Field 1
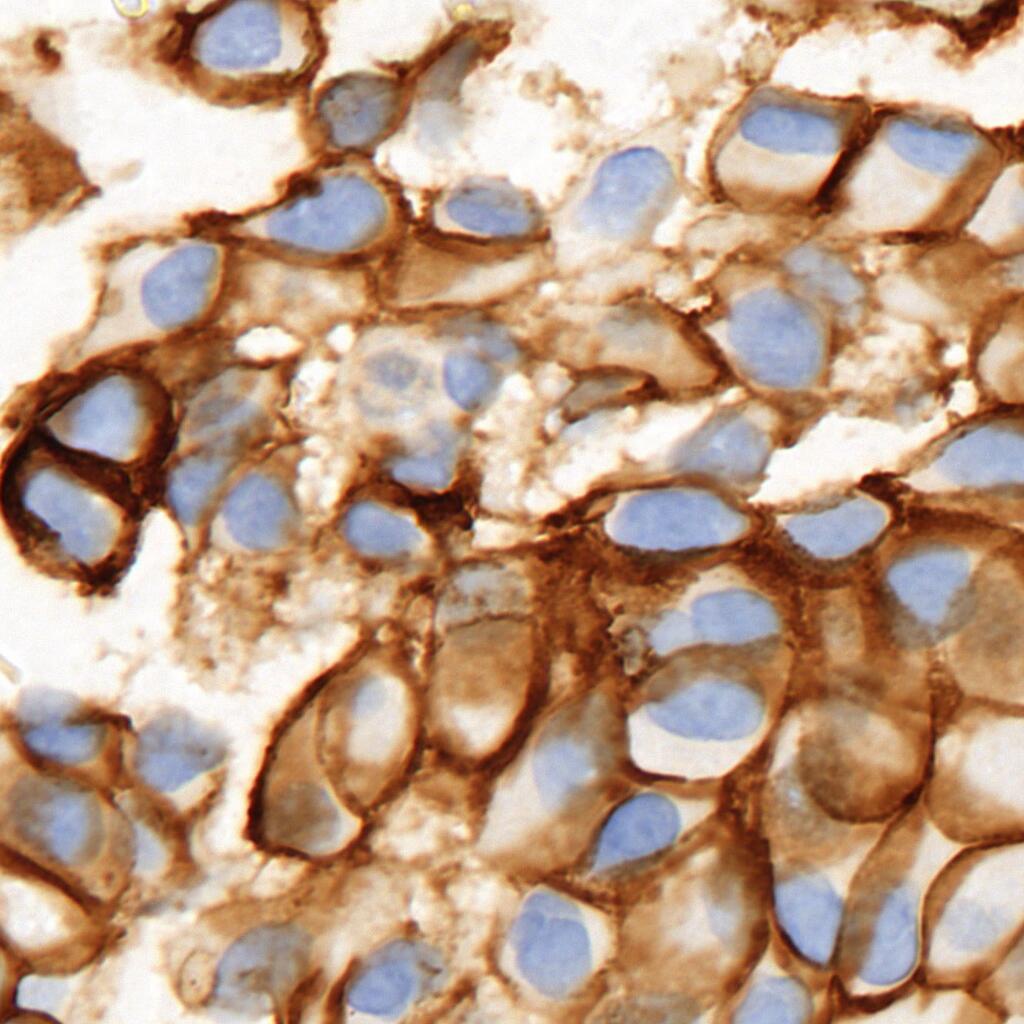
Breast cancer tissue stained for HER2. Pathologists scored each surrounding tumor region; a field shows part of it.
{"region_her2_score": "3+", "interpretation": "positive"}
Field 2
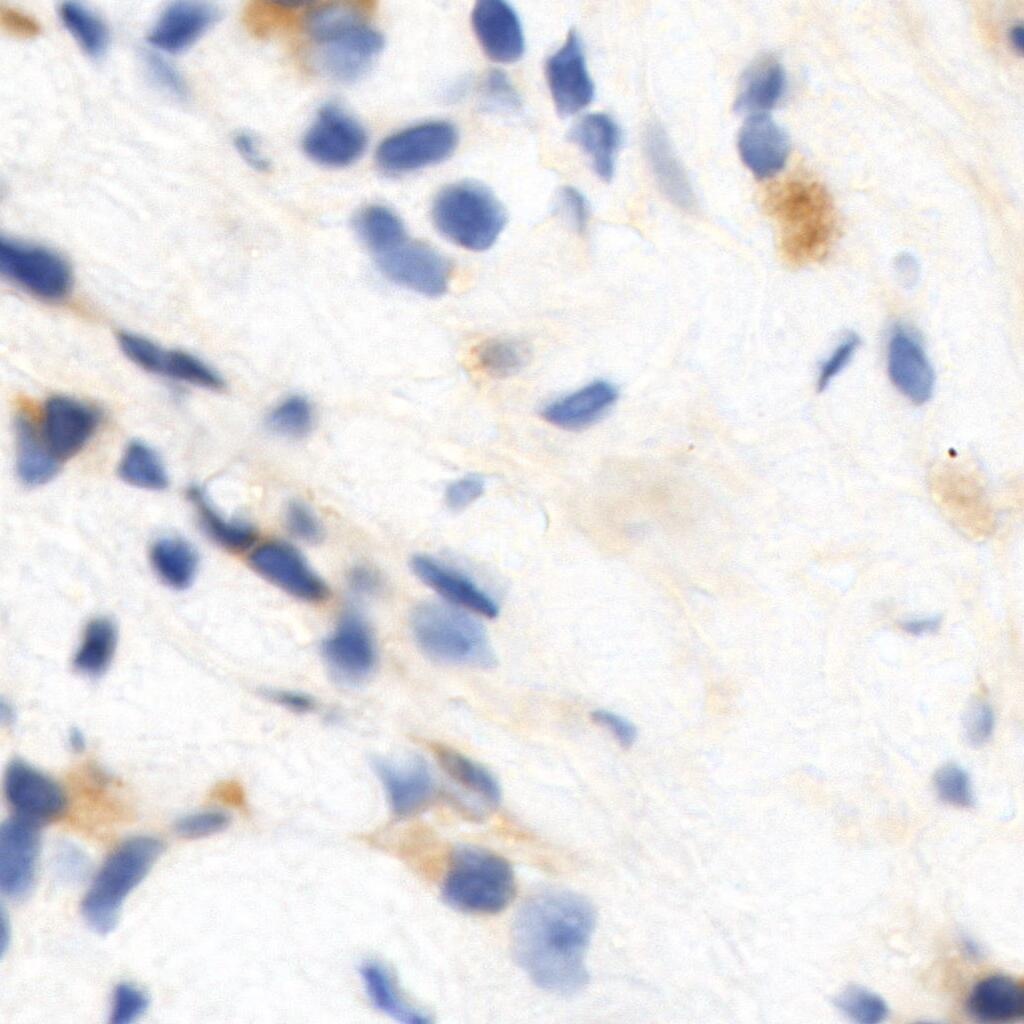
{"region_her2_score": "0", "interpretation": "negative"}
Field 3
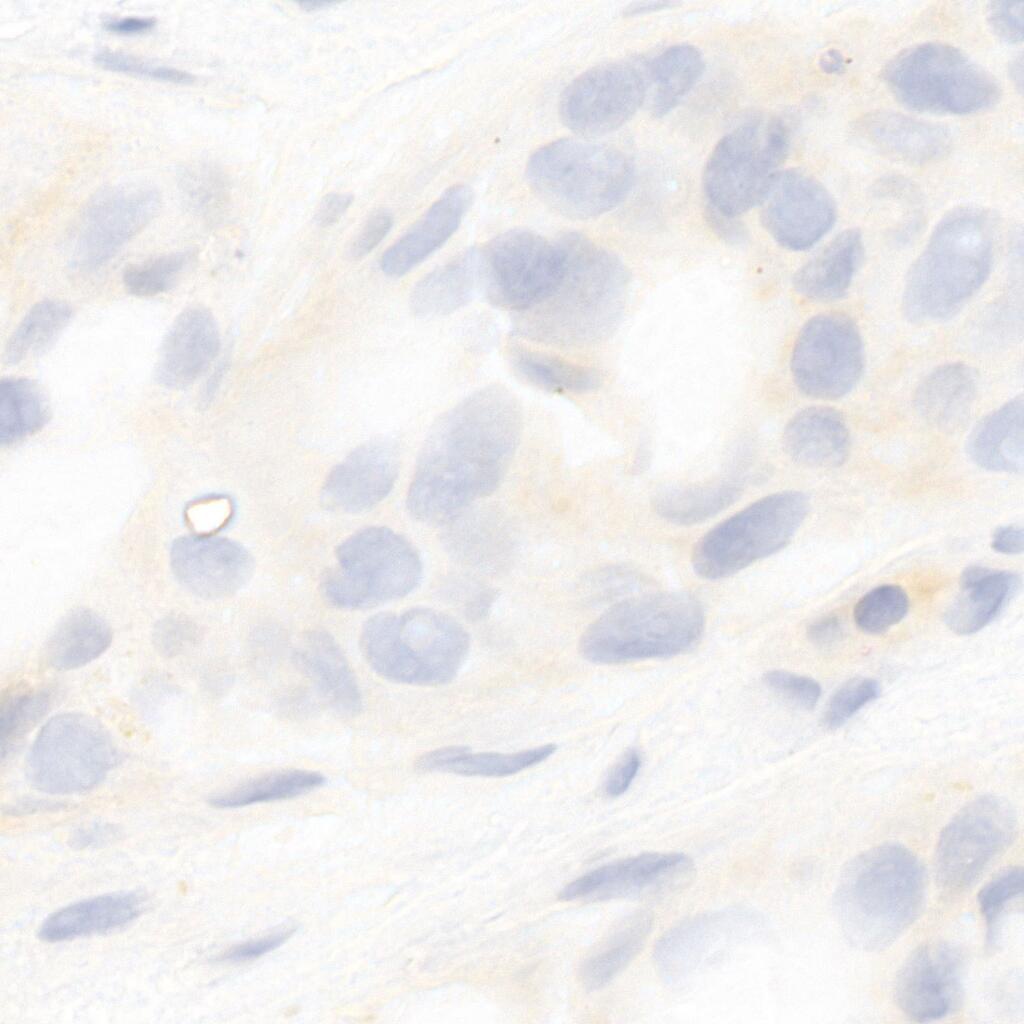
{"region_her2_score": "0", "interpretation": "negative"}
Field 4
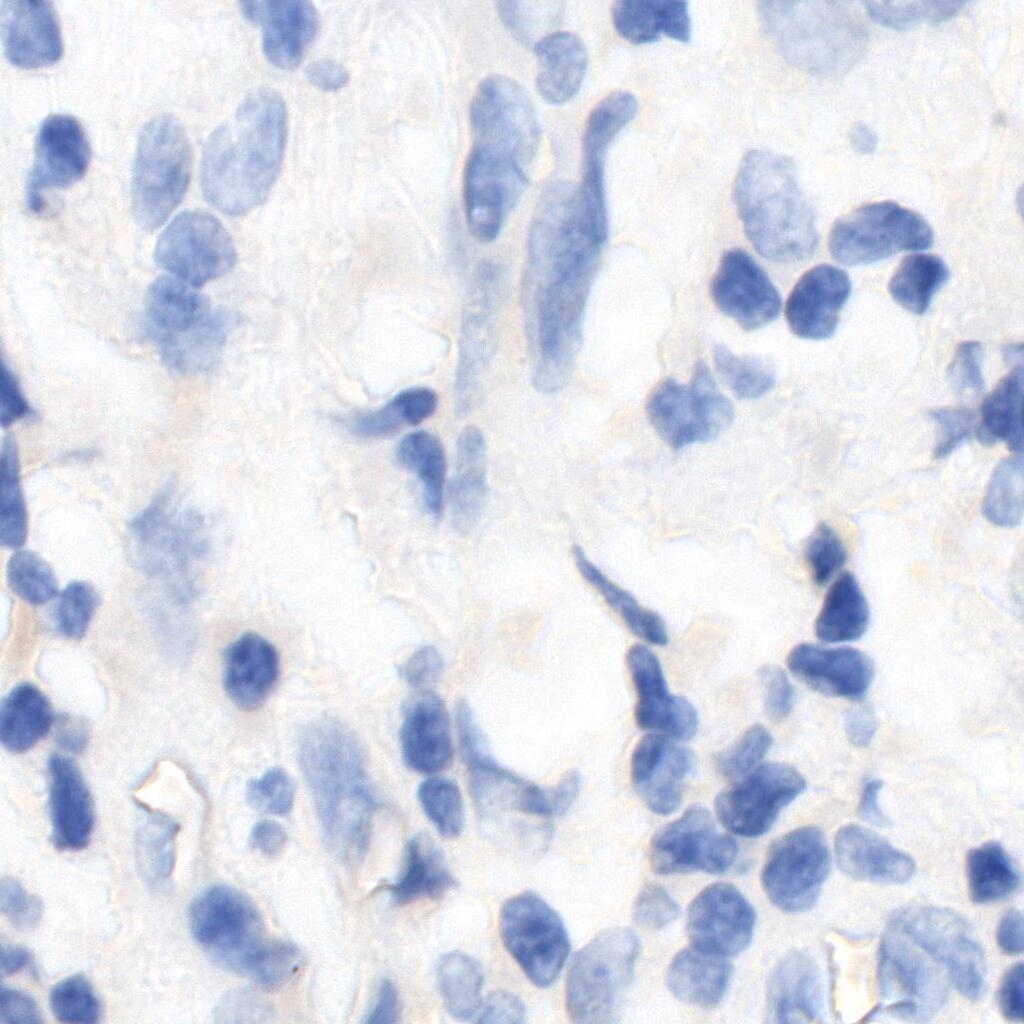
{"region_her2_ihc_score": "0", "interpretation": "negative"}